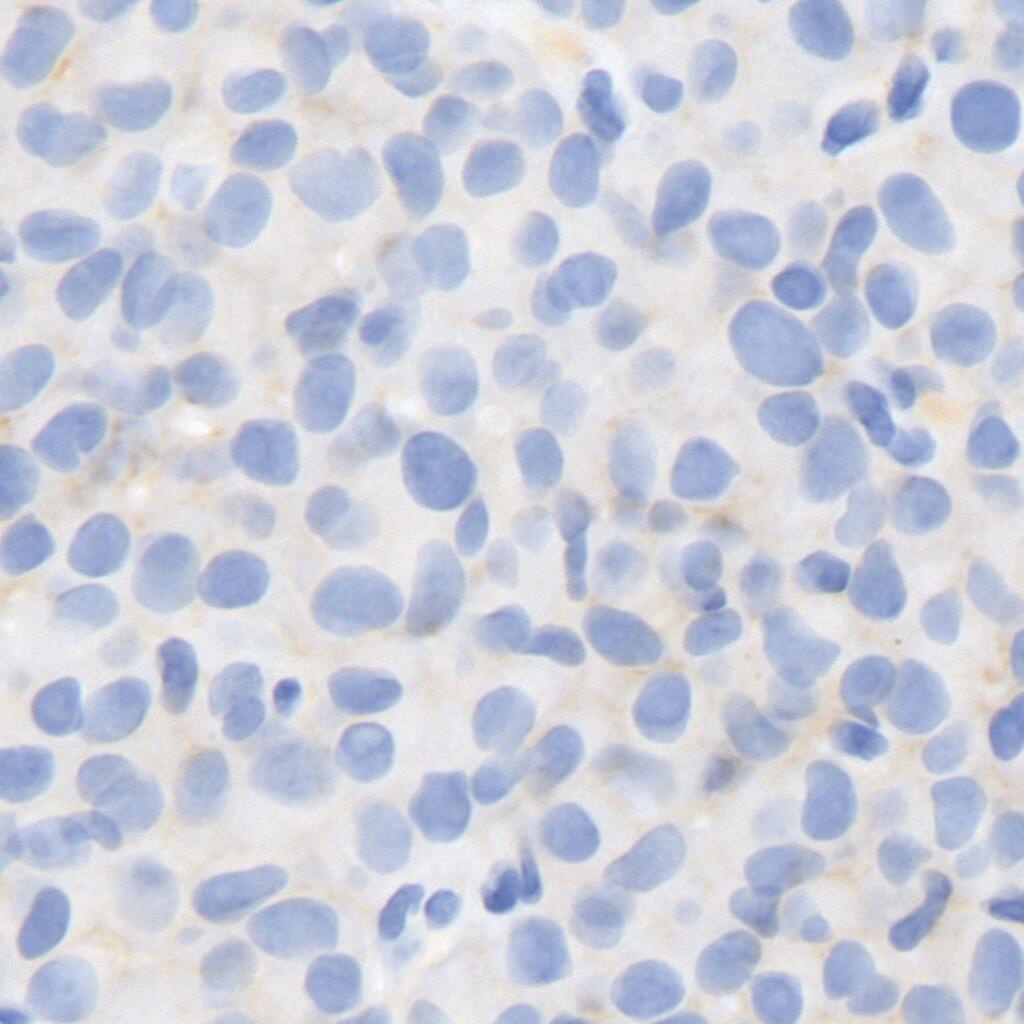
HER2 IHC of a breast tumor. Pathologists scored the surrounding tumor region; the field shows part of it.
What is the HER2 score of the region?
The region is negative for HER2 by immunohistochemistry (score 0). A patient's HER2 score is read over the whole tumor, not one field.